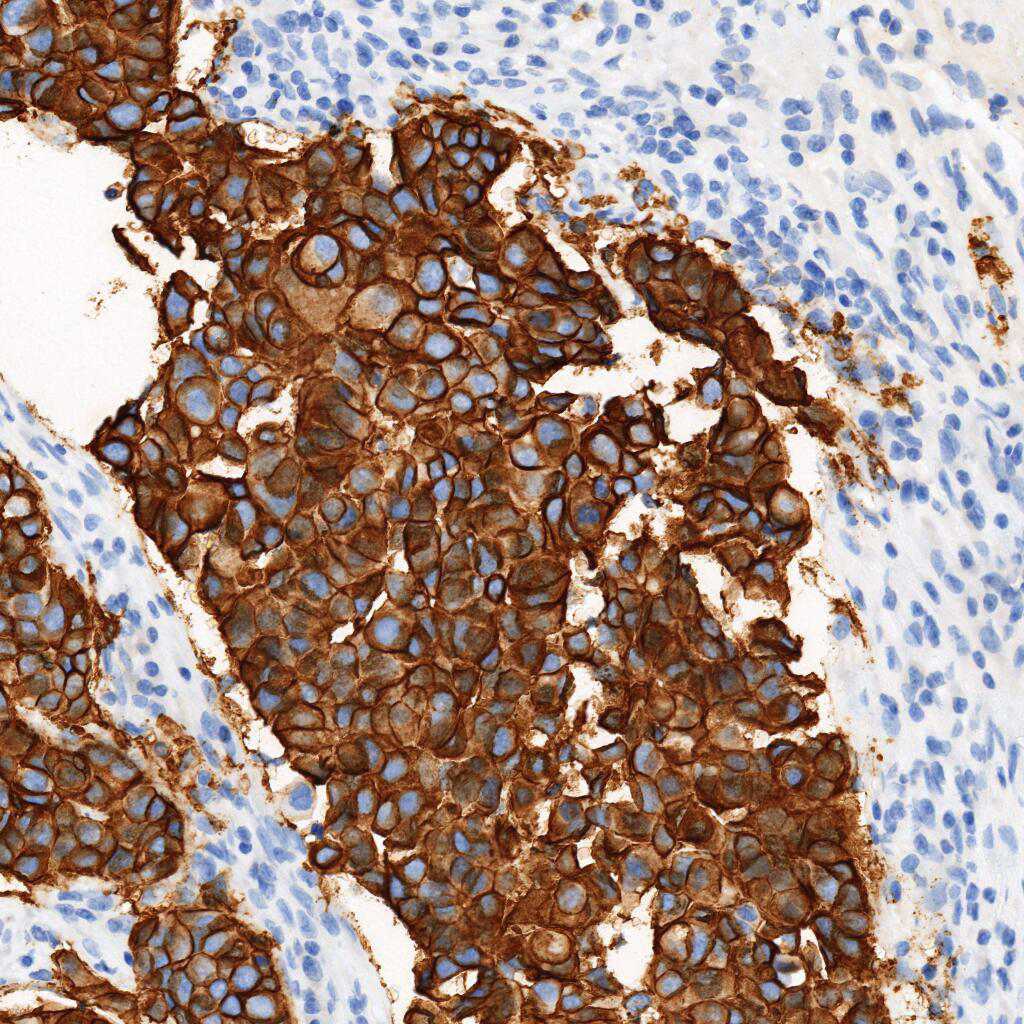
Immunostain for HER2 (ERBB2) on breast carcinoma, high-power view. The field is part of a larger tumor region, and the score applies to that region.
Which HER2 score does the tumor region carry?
The region is positive for HER2 by immunohistochemistry (score 3+).